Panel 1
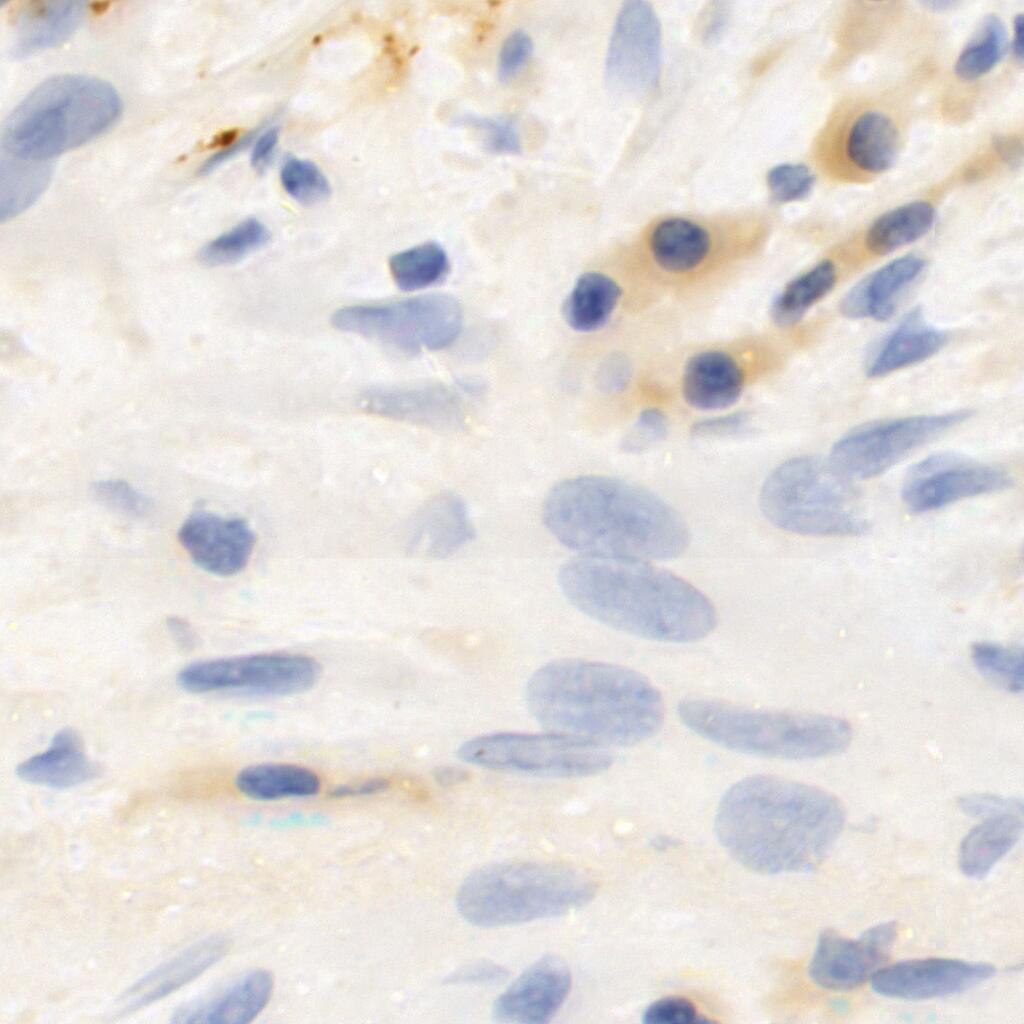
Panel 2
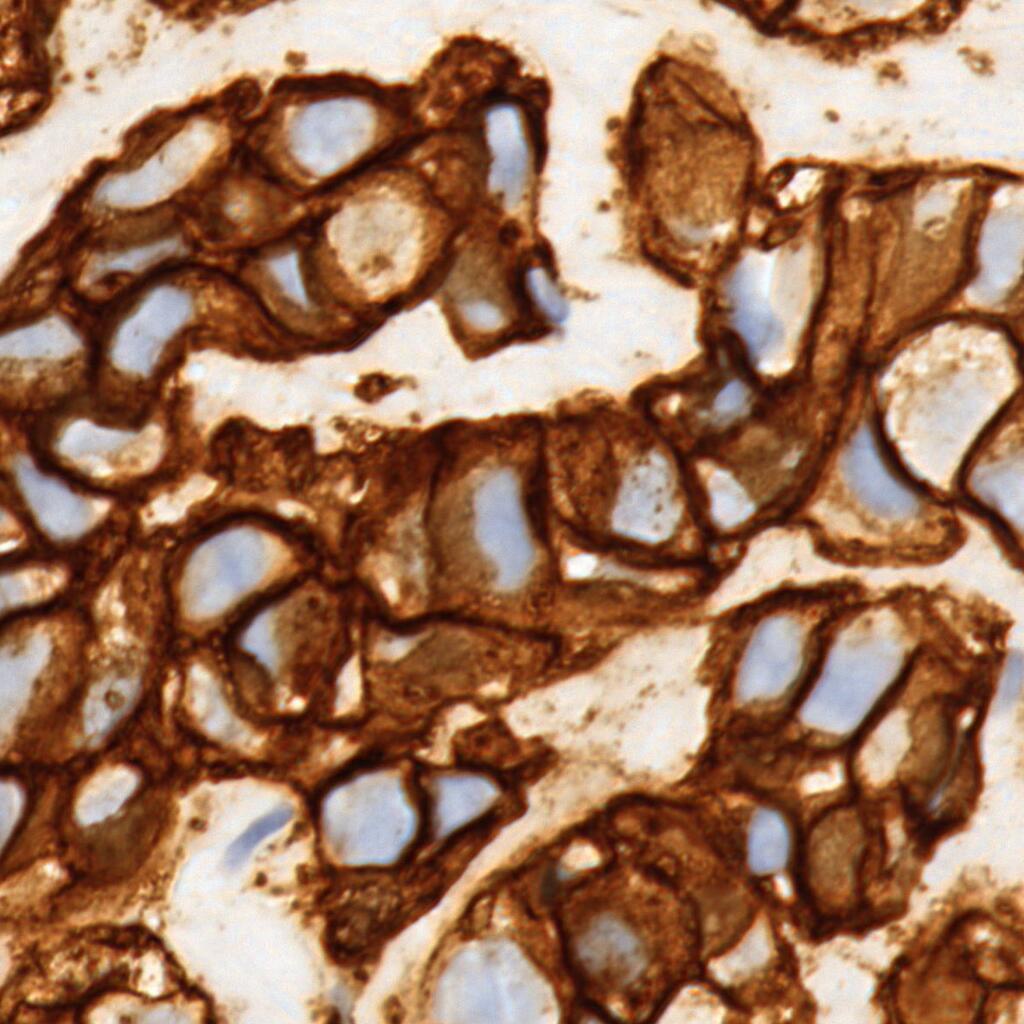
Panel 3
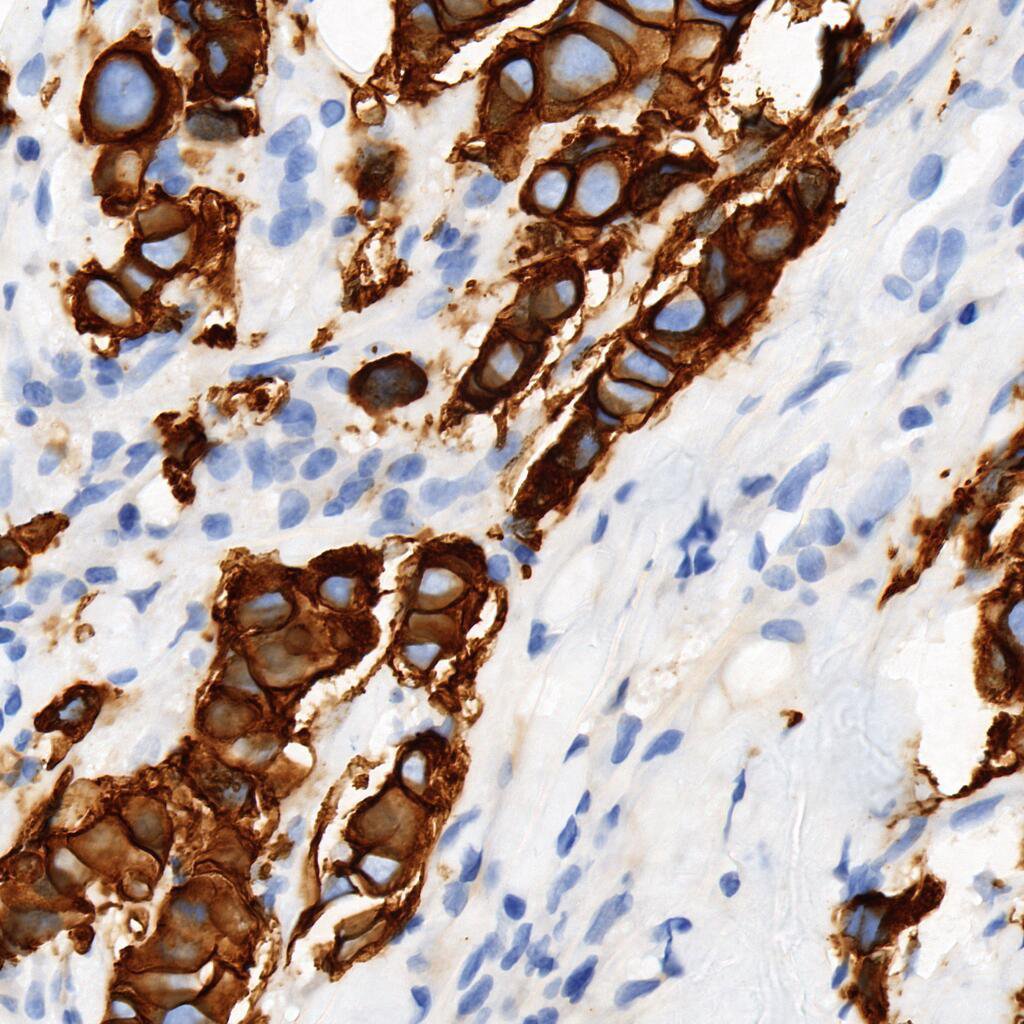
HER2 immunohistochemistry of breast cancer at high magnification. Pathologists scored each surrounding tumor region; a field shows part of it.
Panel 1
IHC score of the tumor region: 1+, negative.
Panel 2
The region is positive for HER2 by immunohistochemistry (score 3+).
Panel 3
The region scores 3+, which is positive.